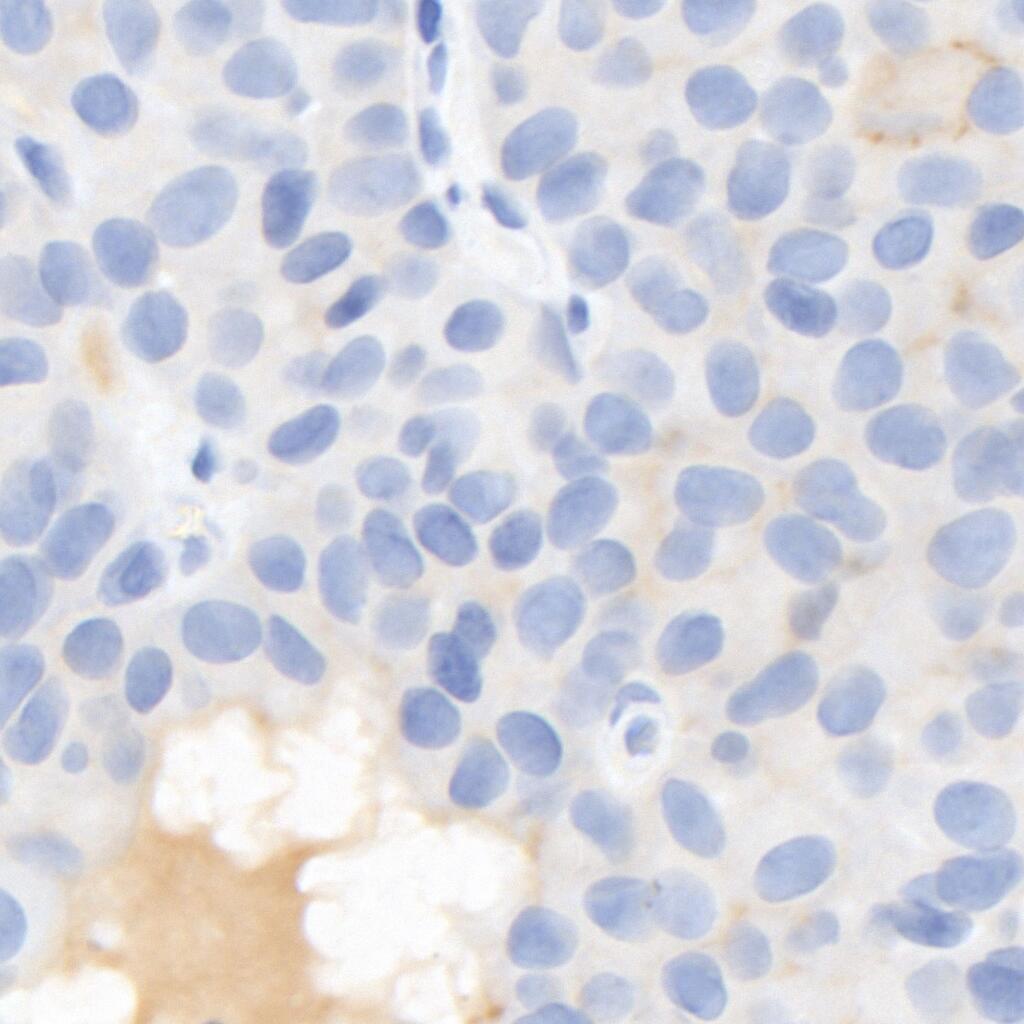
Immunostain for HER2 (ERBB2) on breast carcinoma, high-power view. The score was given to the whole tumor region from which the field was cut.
Region's HER2 IHC score: 0, negative.